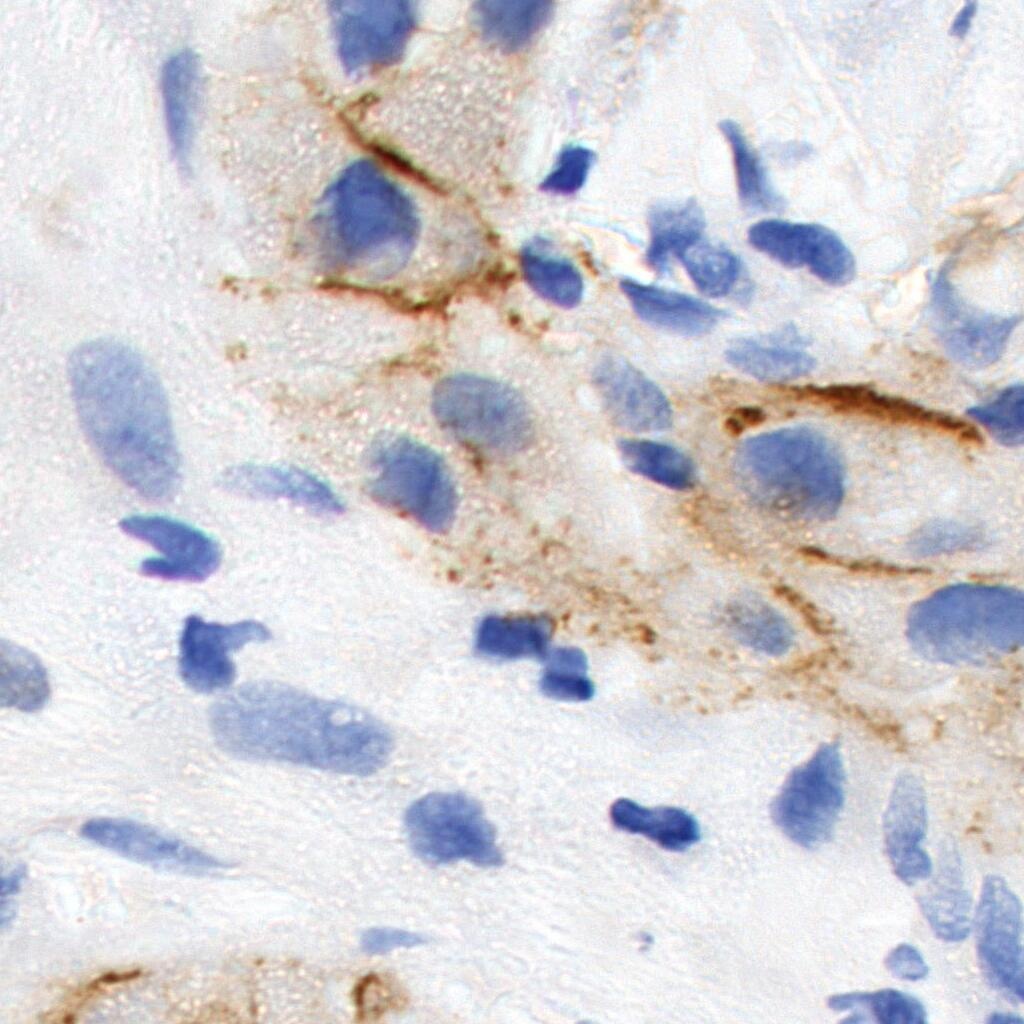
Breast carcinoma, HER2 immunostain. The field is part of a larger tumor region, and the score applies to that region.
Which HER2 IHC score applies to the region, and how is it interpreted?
The region is equivocal for HER2 by immunohistochemistry (score 2+).